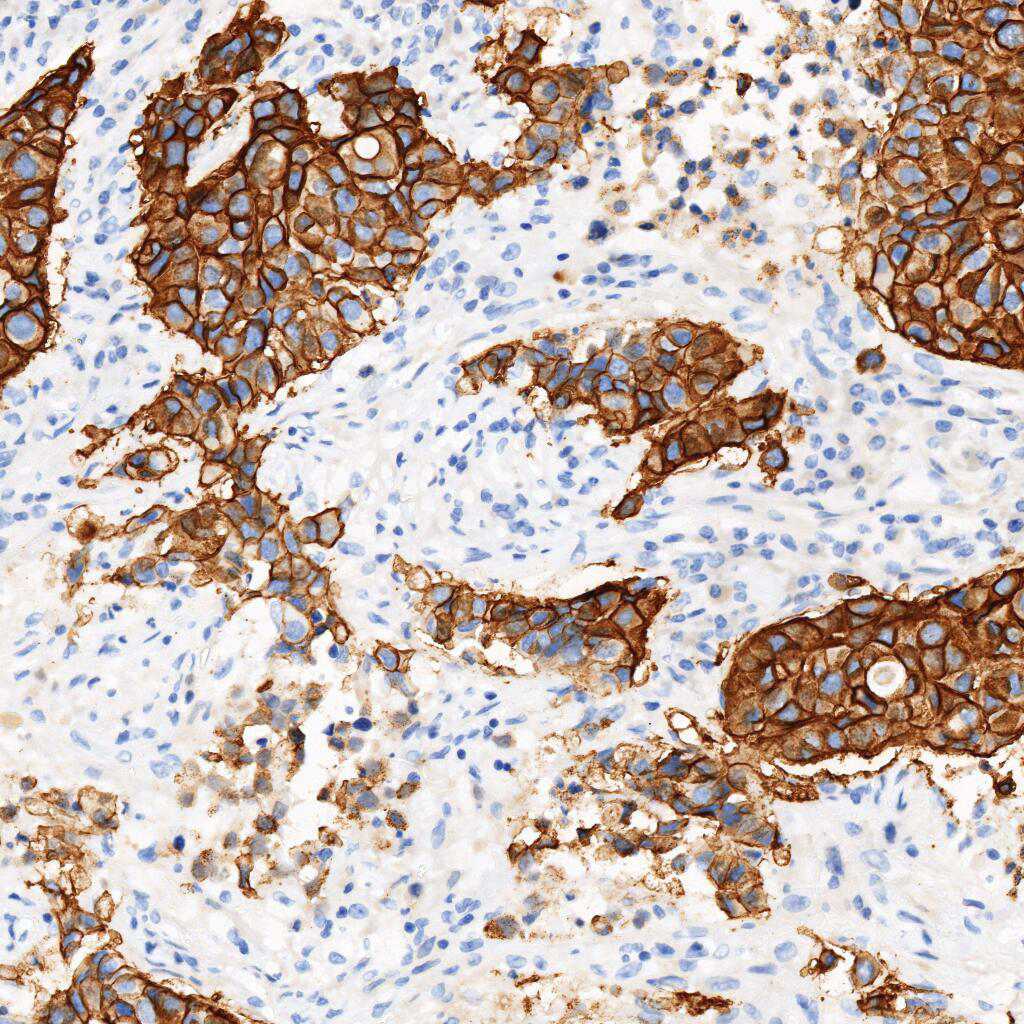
HER2 IHC of a breast tumor.
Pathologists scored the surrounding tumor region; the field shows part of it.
{"region_her2_score": "3+", "interpretation": "positive"}